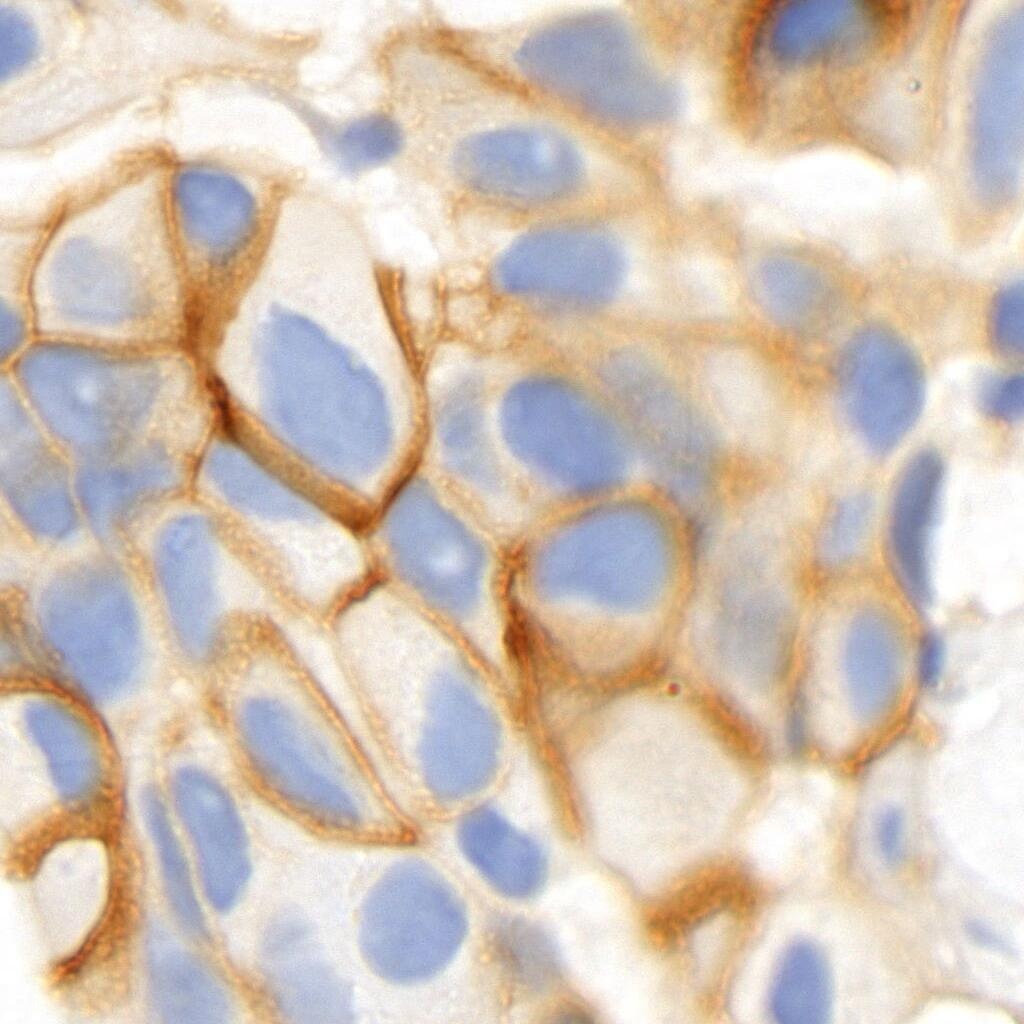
Immunostain for HER2 (ERBB2) on breast carcinoma, high-power view.
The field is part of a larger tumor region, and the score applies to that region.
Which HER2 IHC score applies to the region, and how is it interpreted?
IHC score of the tumor region: 2+ (equivocal).